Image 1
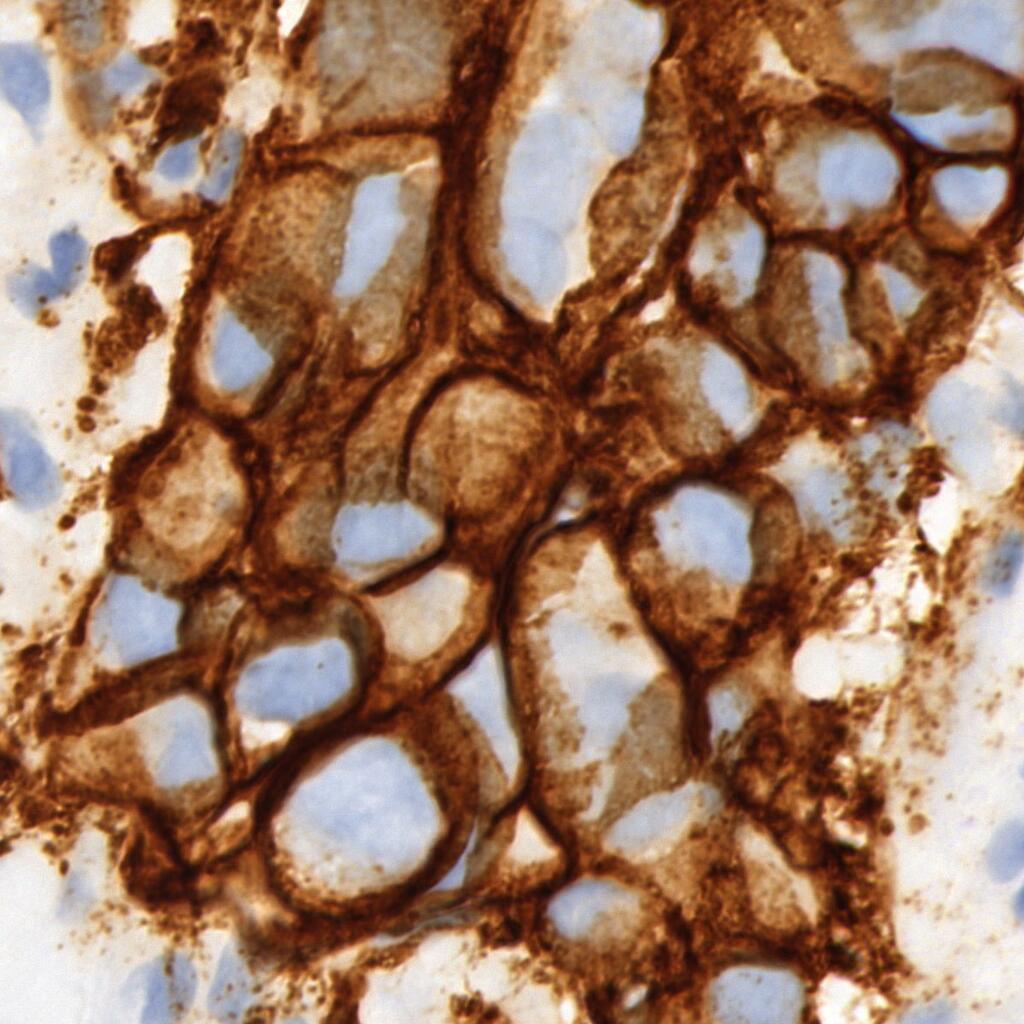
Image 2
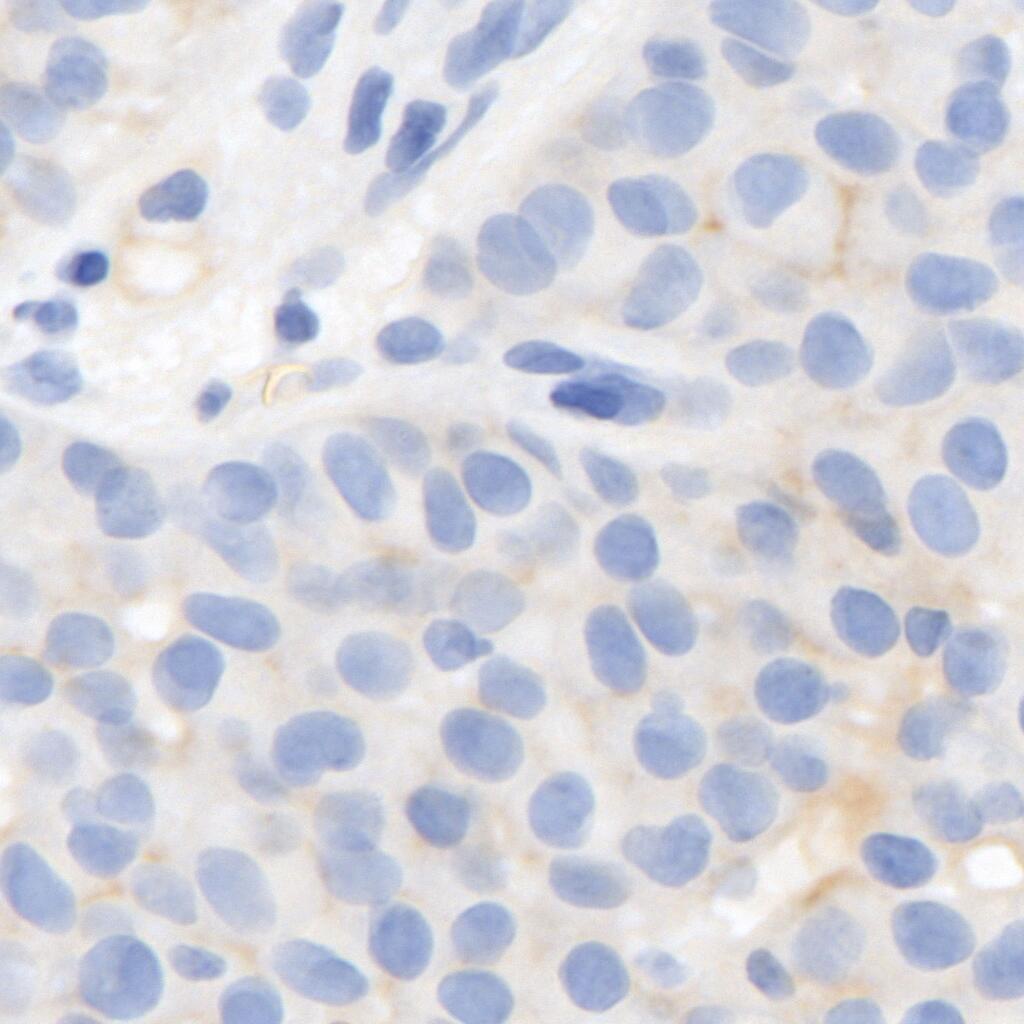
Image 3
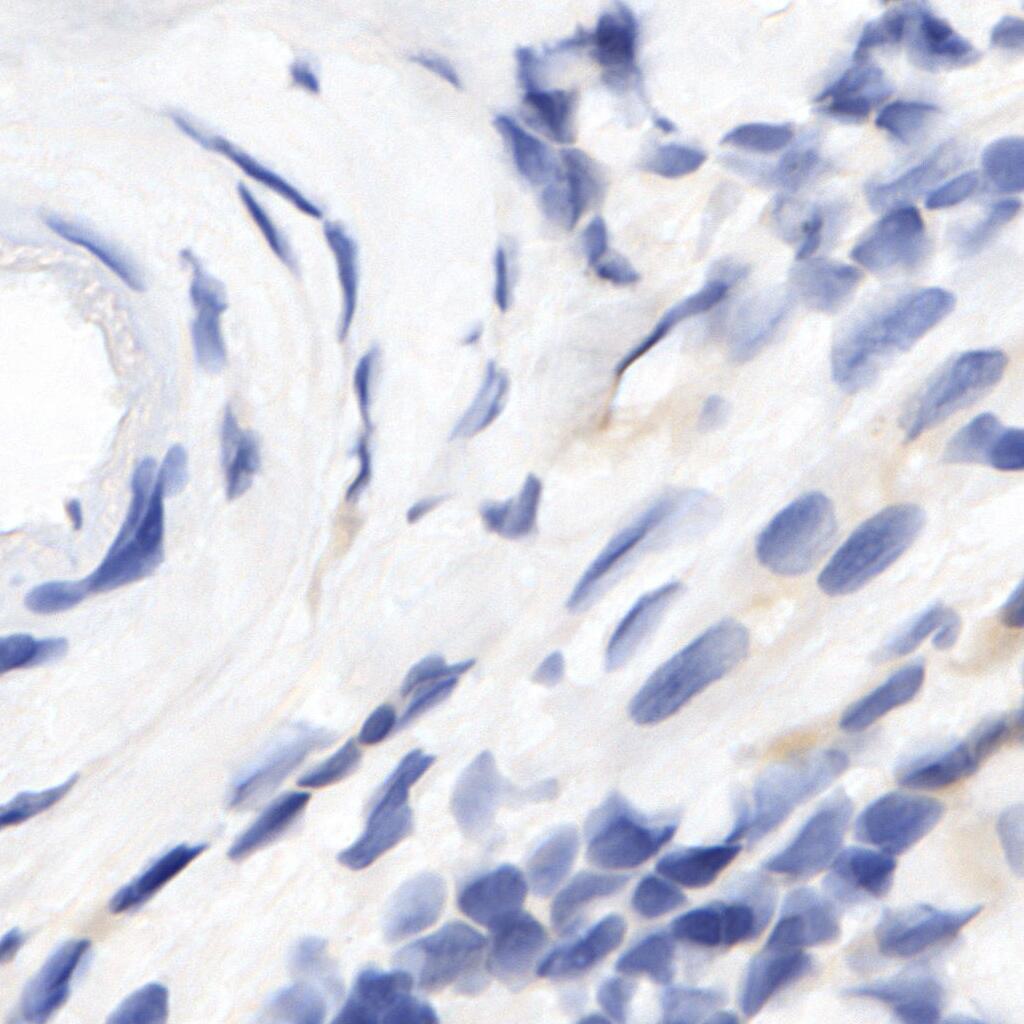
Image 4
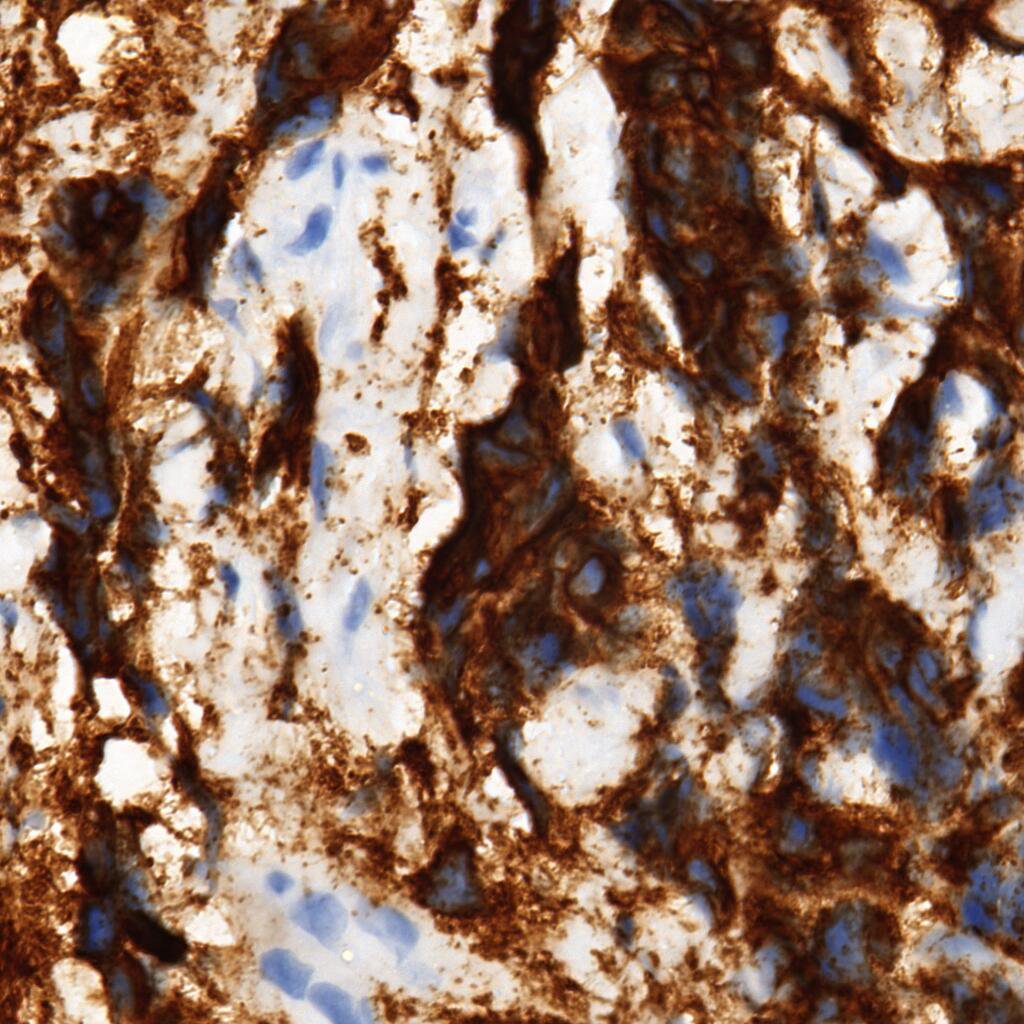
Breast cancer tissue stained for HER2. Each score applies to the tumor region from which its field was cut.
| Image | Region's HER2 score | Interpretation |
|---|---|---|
| 1 | 3+ | positive |
| 2 | 0 | negative |
| 3 | 0 | negative |
| 4 | 3+ | positive |